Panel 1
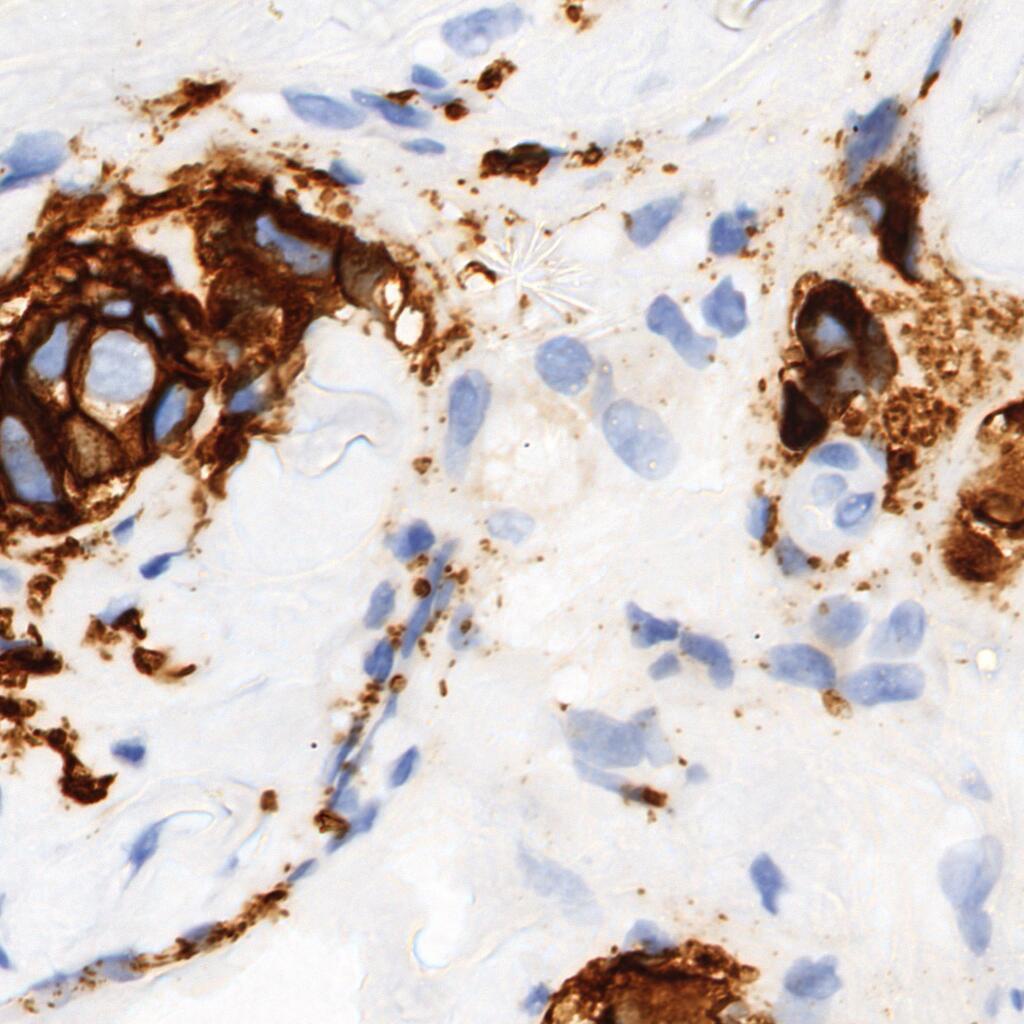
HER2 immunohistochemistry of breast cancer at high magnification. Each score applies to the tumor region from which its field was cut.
{"region_her2_score": "3+", "interpretation": "positive"}
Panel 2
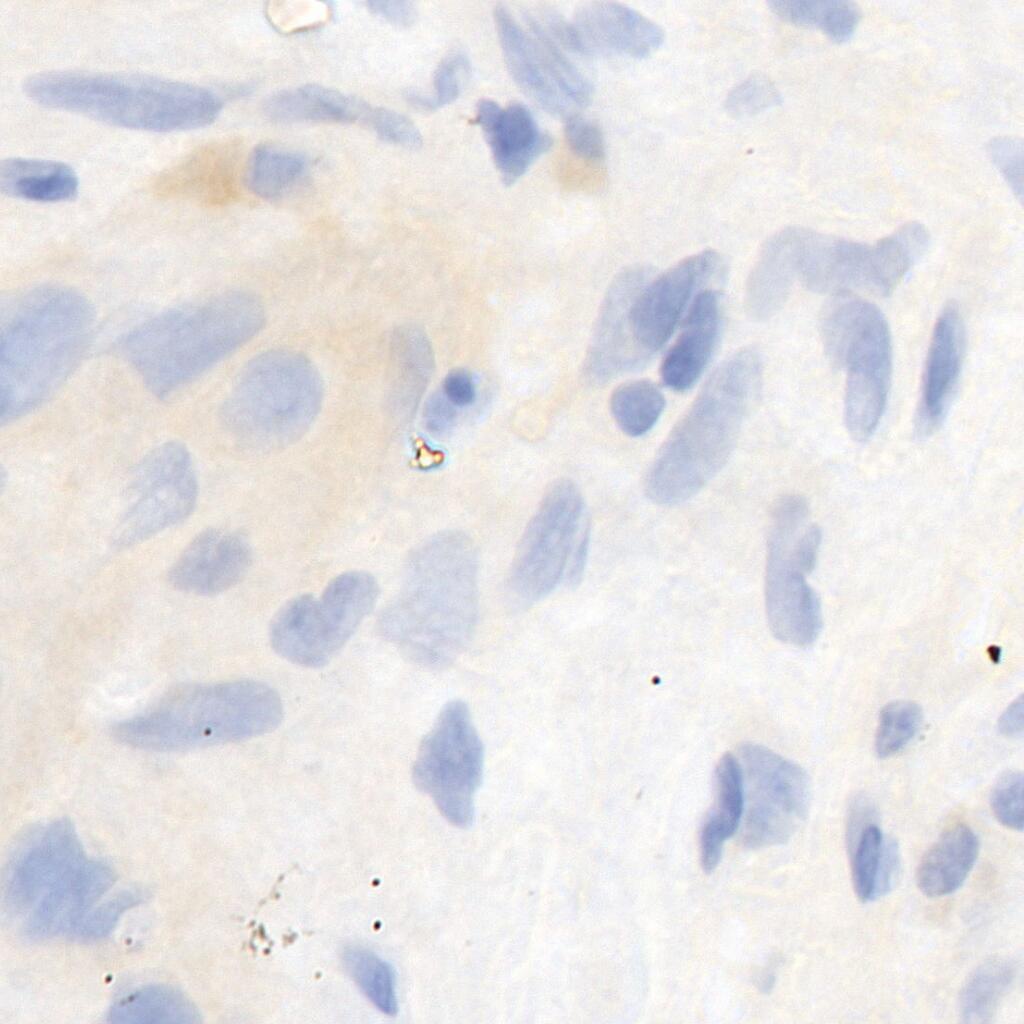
{"region_her2_score": "0", "interpretation": "negative"}
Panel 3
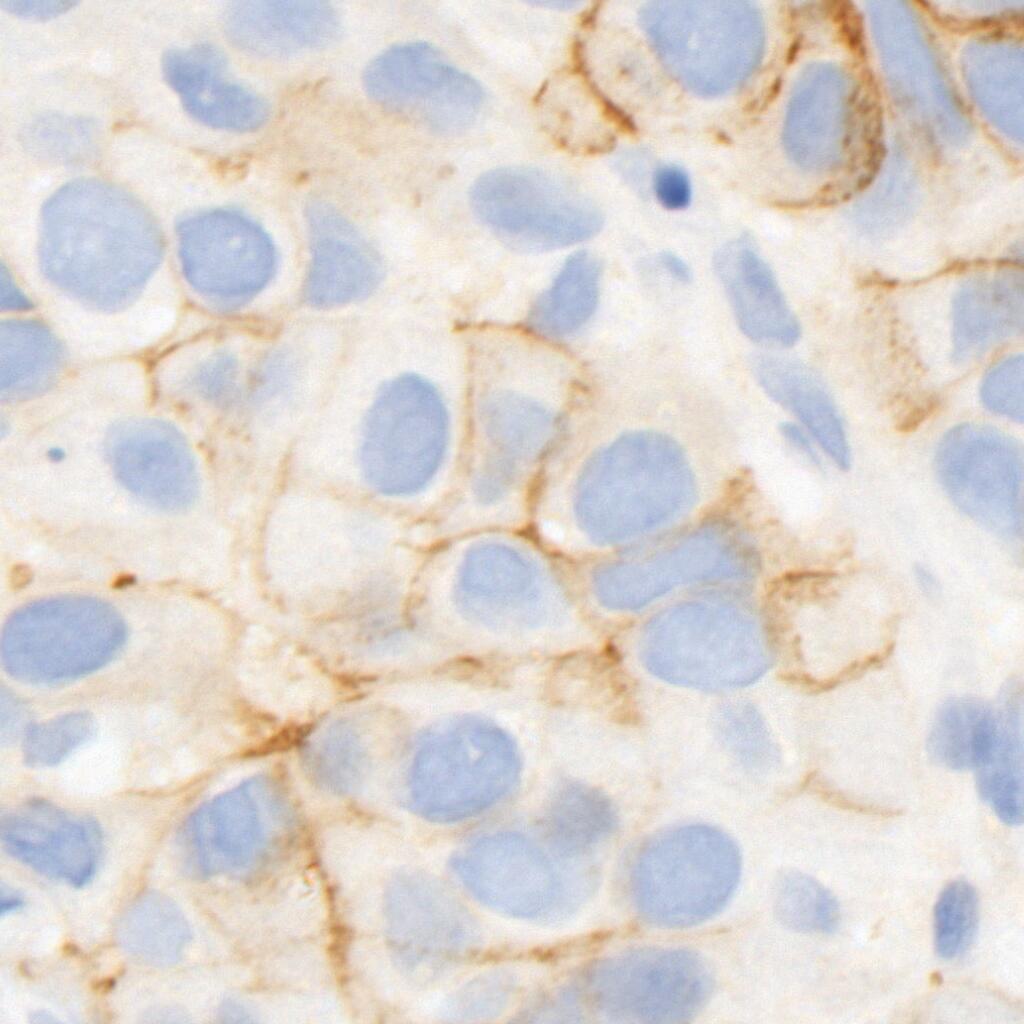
{"region_her2_ihc_score": "1+", "interpretation": "negative"}
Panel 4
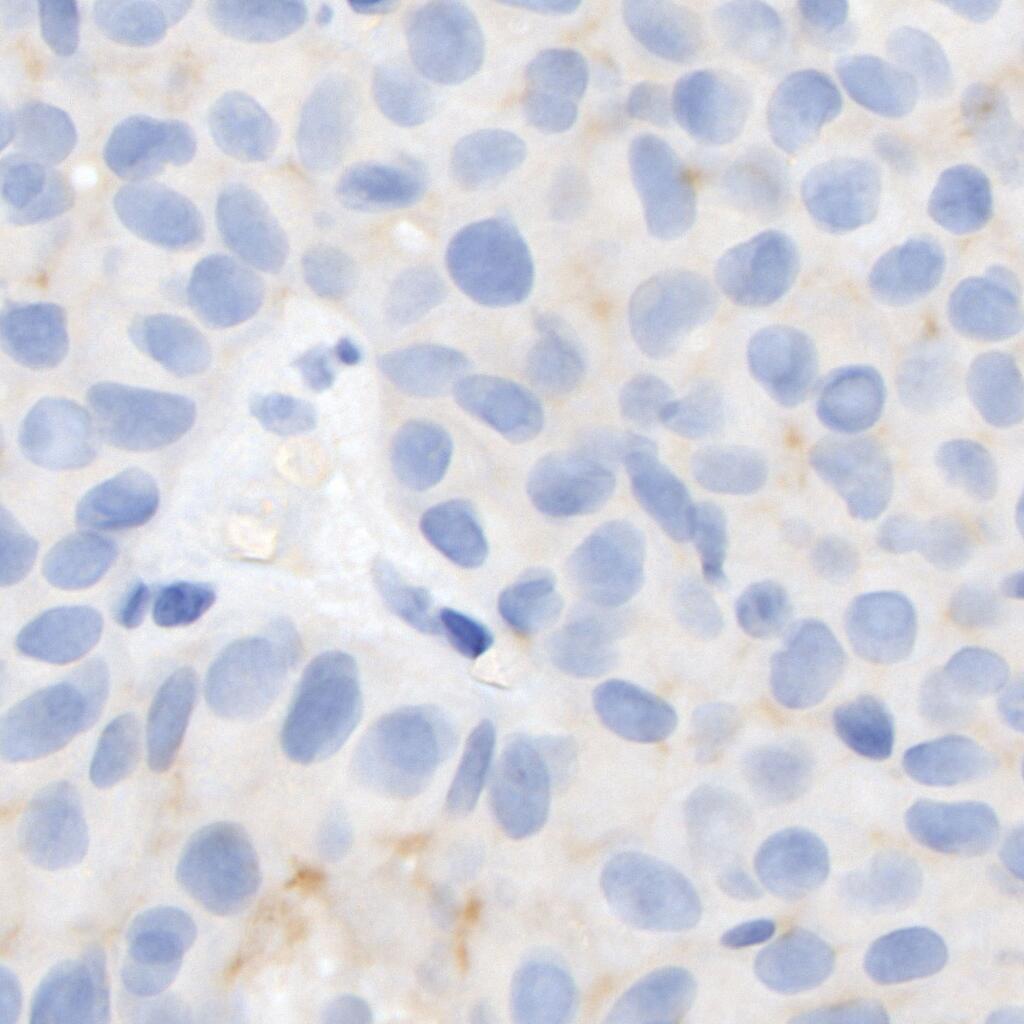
{"region_her2_score": "0", "interpretation": "negative"}